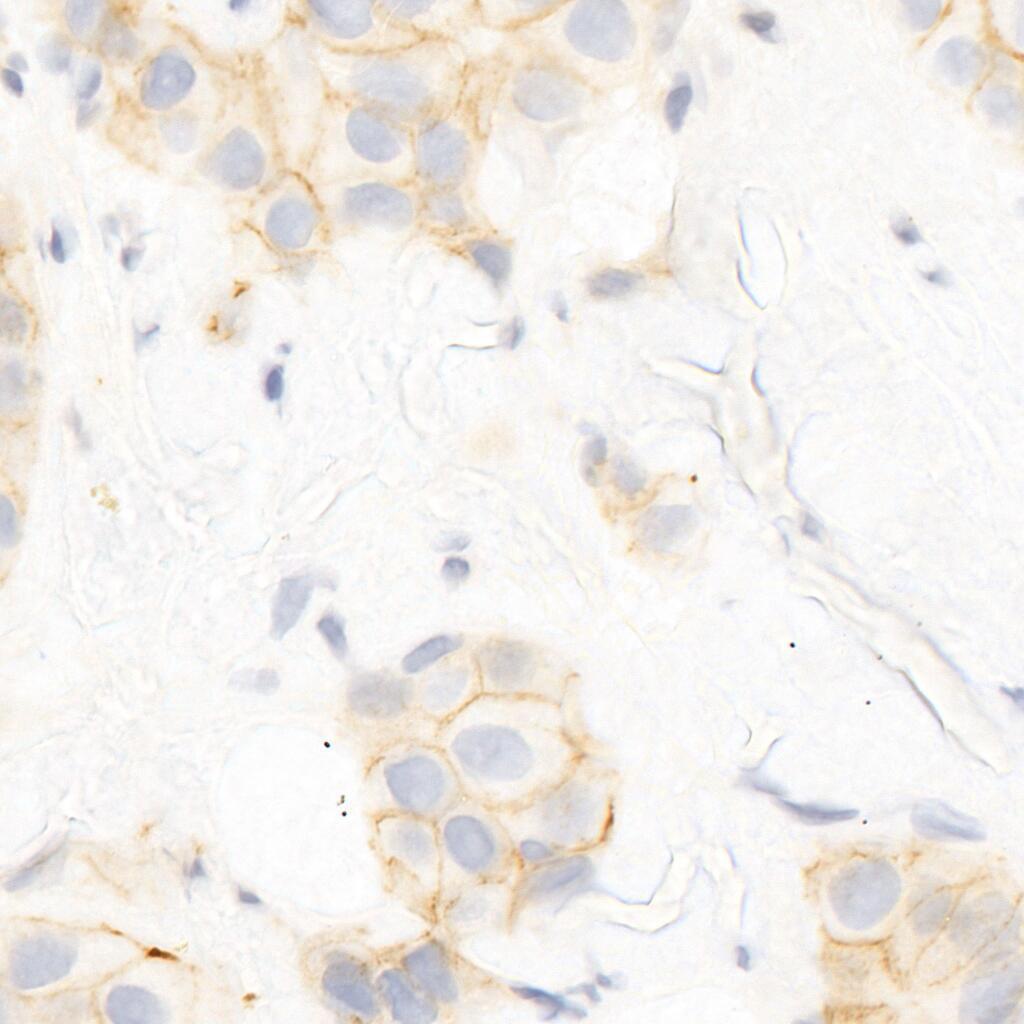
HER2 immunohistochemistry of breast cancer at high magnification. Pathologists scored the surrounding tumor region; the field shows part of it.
HER2 score of the region: 1+
Interpretation: negative